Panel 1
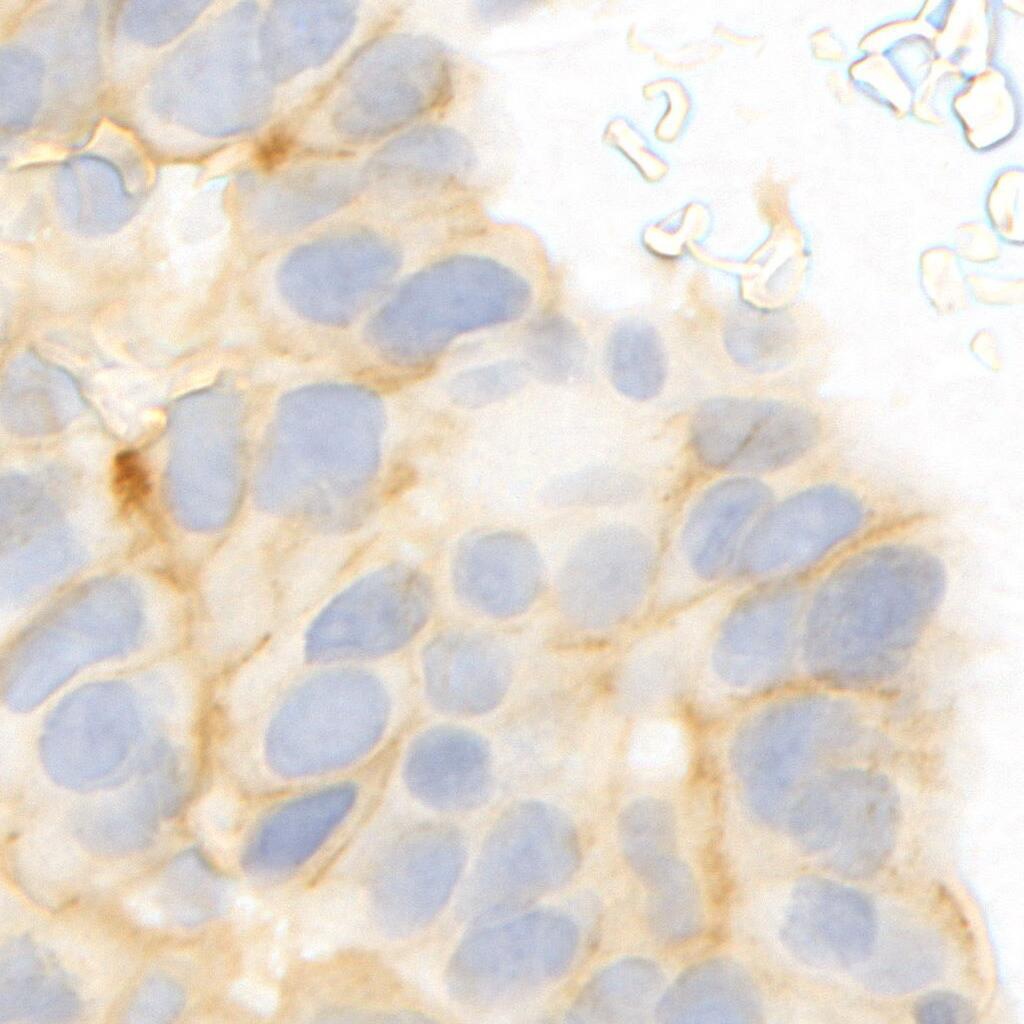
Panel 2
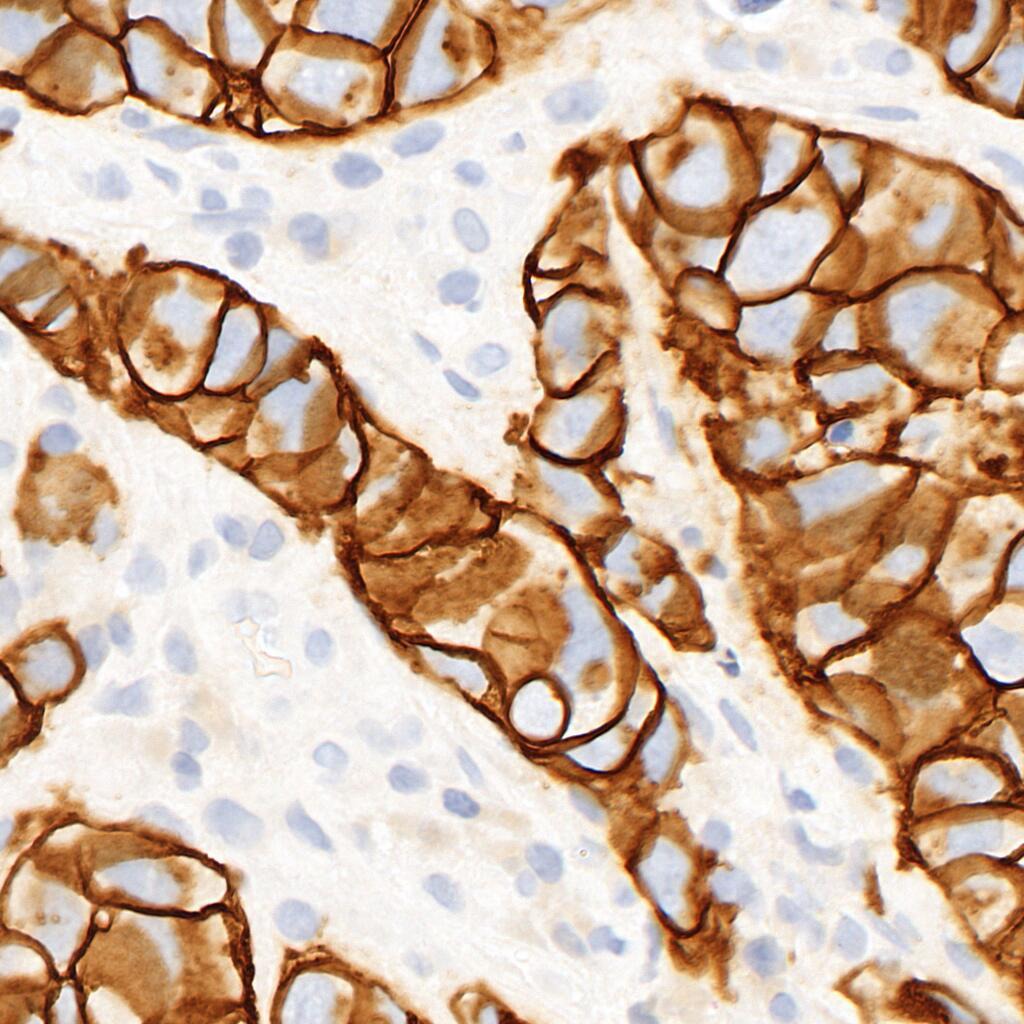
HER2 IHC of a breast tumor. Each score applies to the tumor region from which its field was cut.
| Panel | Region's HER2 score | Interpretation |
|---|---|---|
| 1 | 1+ | negative |
| 2 | 3+ | positive |